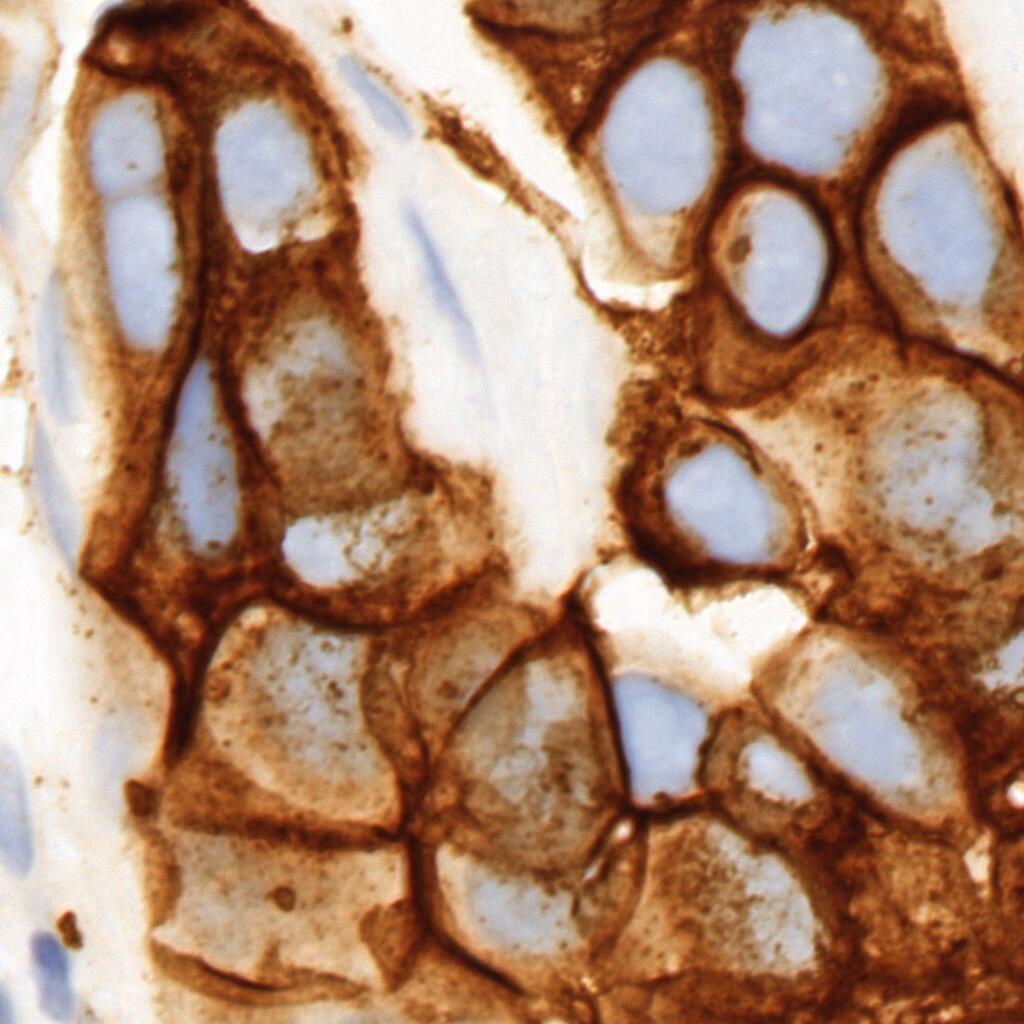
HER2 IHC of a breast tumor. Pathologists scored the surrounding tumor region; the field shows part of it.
Region's HER2 IHC score: 3+
Interpretation: positive